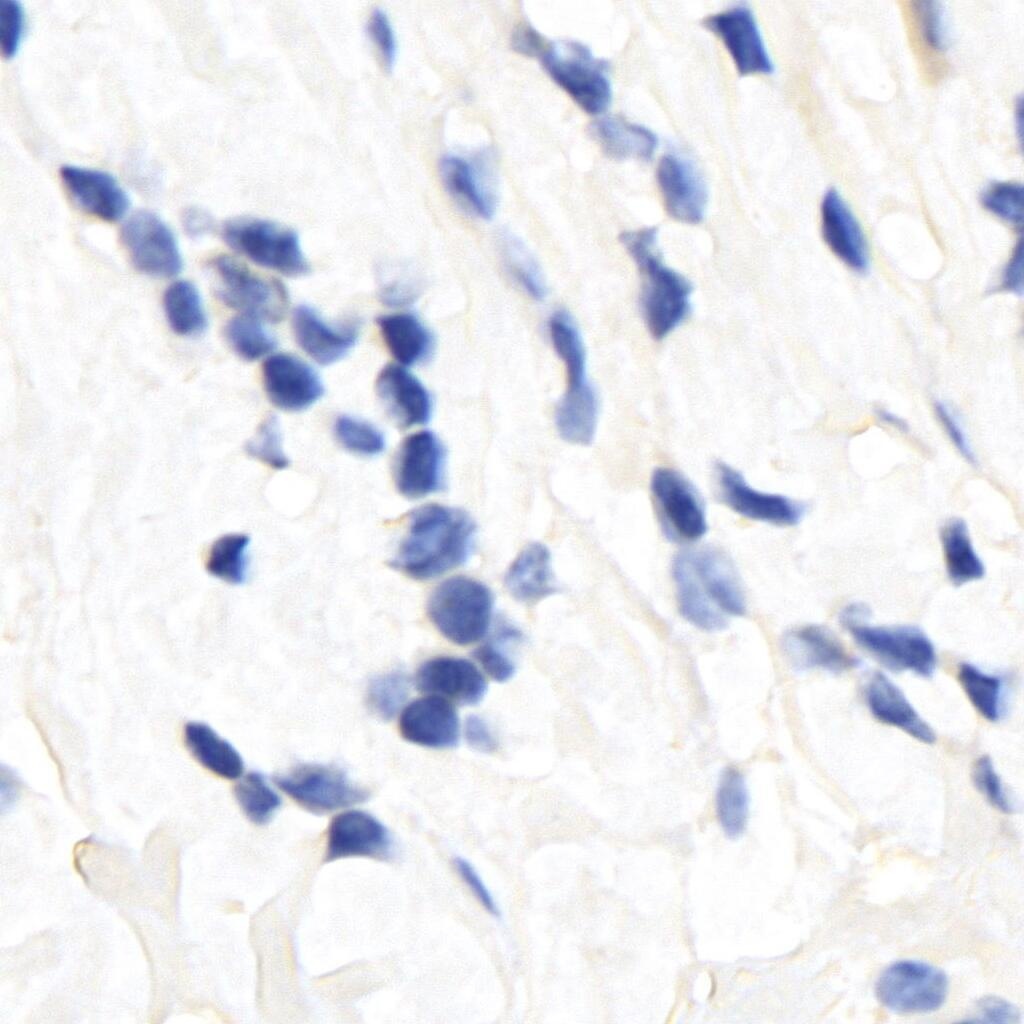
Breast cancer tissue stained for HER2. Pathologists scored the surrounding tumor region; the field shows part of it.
HER2 score of the region: 0
Interpretation: negative